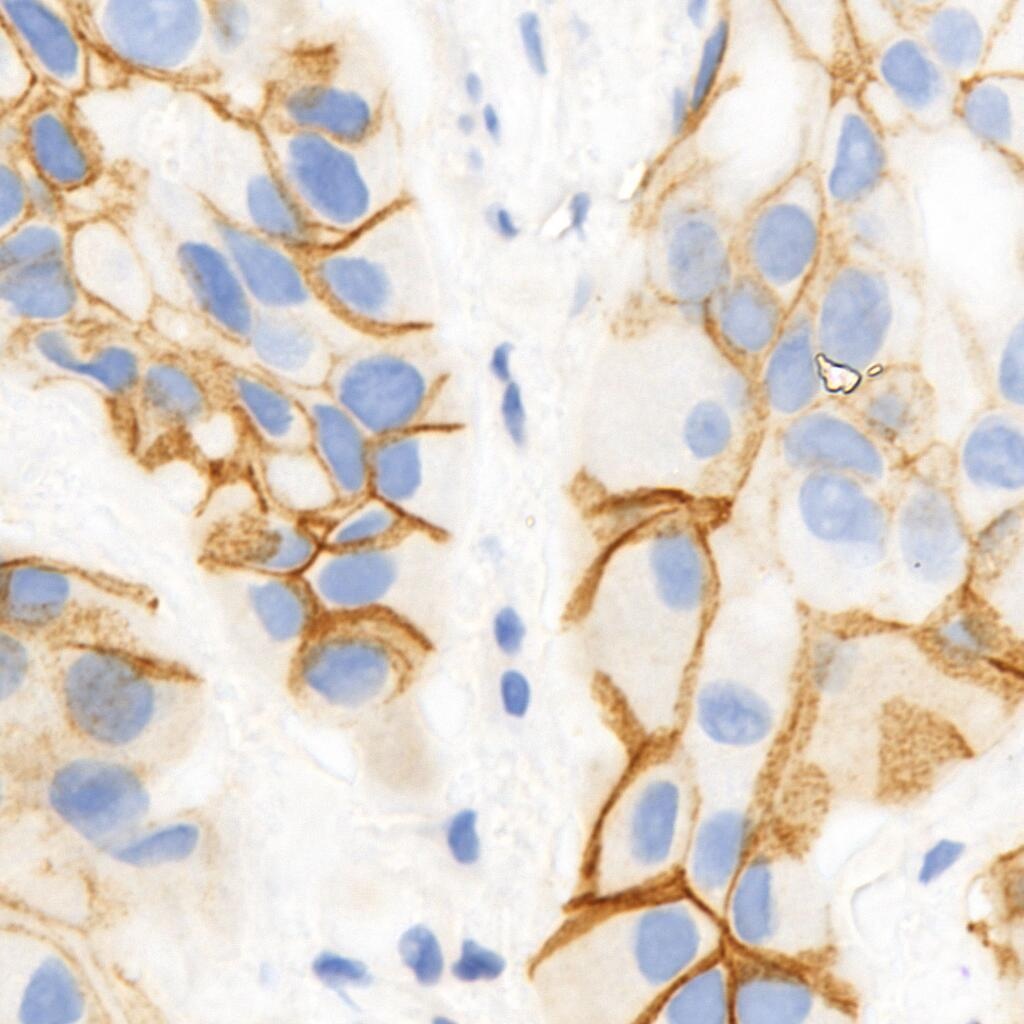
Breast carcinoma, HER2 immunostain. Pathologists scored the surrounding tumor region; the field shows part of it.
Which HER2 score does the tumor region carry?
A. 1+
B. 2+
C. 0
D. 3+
B. 2+